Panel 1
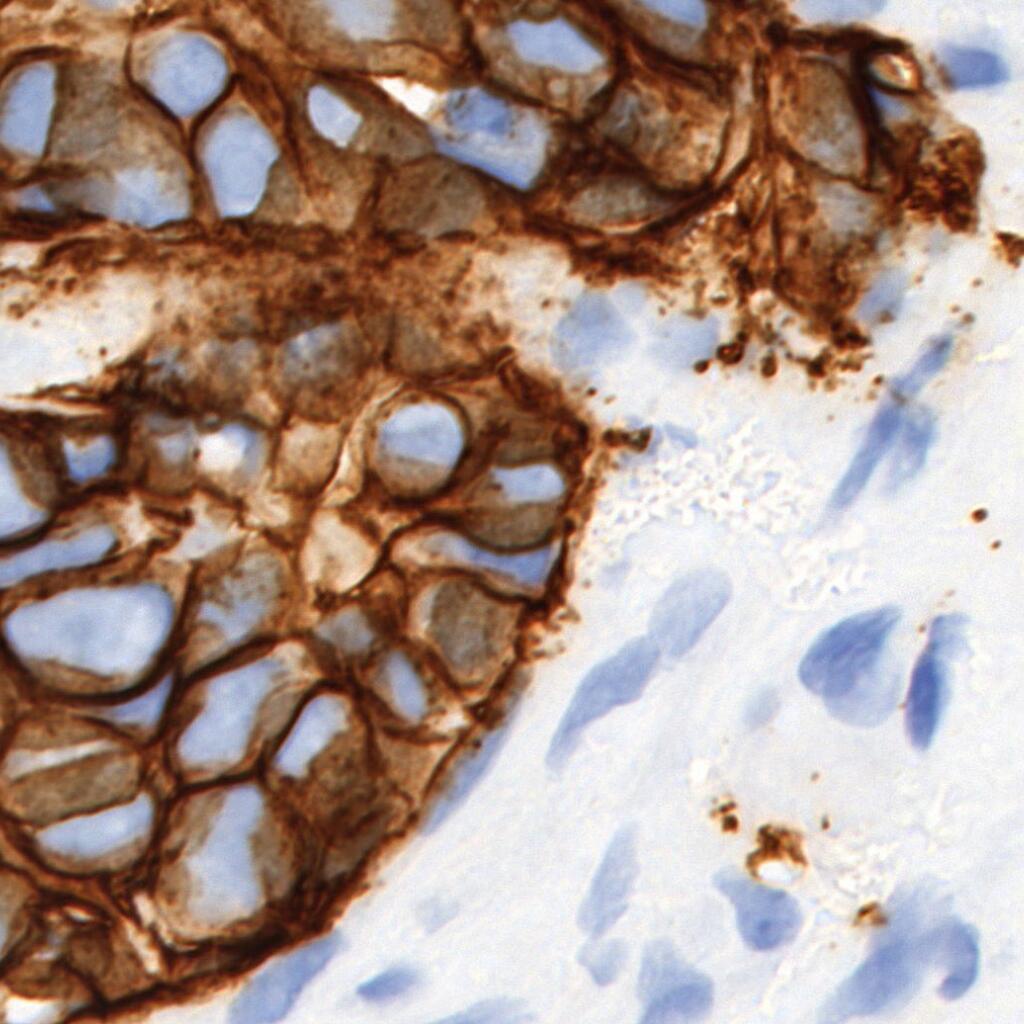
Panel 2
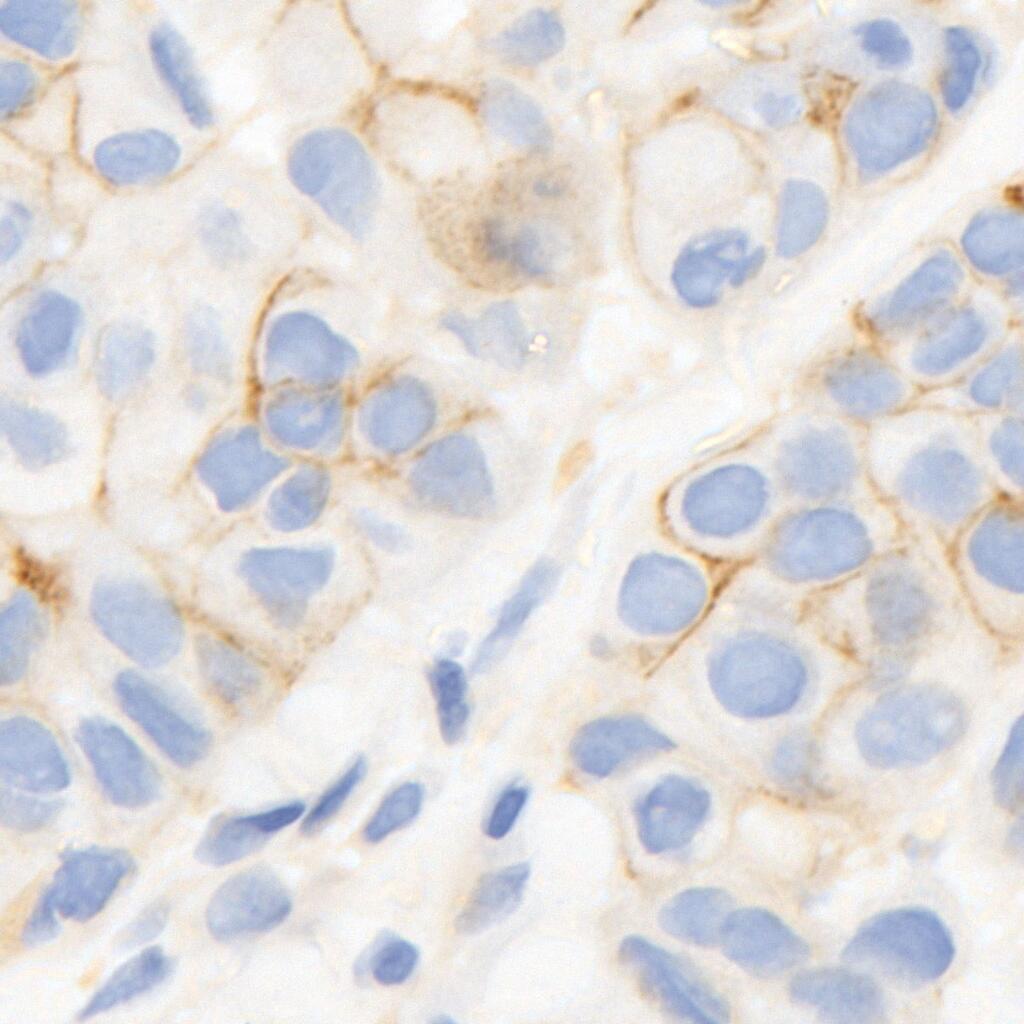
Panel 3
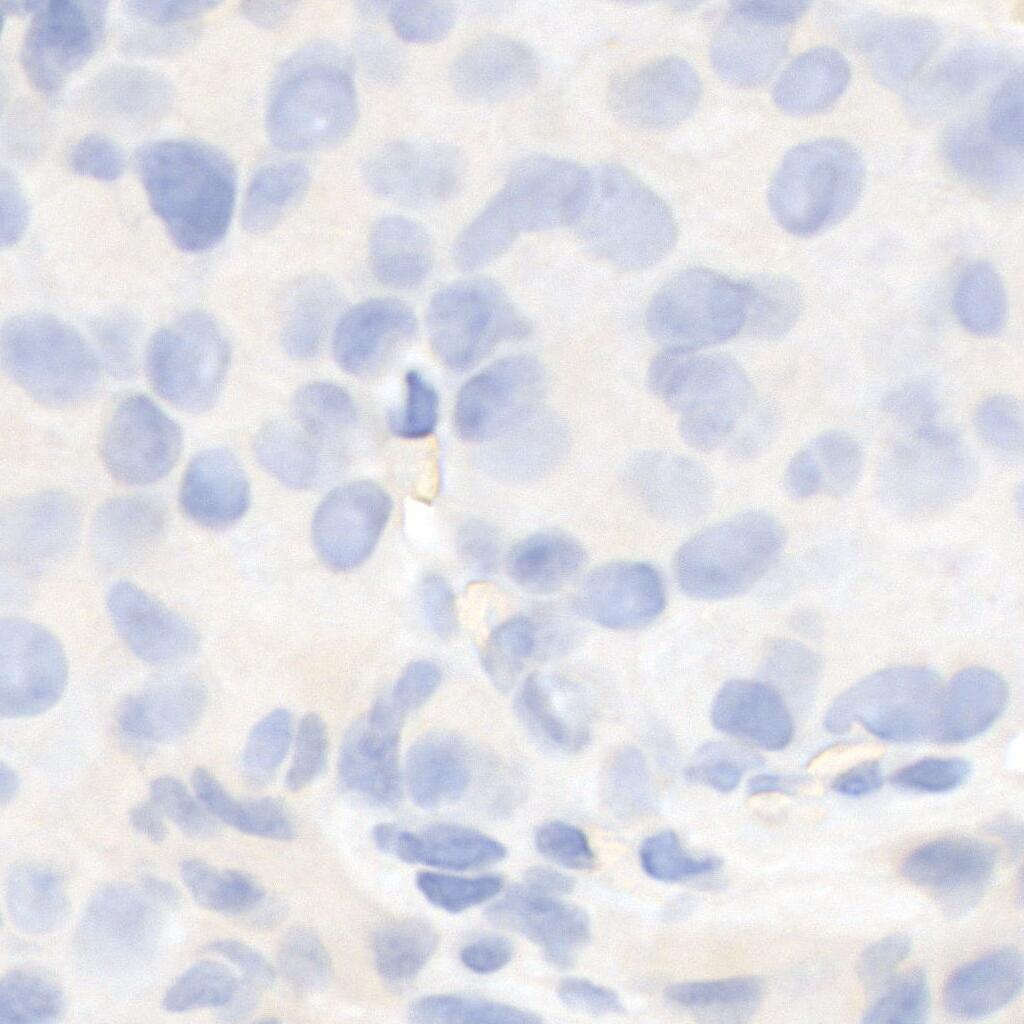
HER2 IHC of a breast tumor.
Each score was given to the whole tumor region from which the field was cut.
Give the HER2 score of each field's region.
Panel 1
HER2 score of the region: 3+, positive. This score means intense, complete circumferential membrane staining in over 10% of tumor cells.
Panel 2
IHC score of the tumor region: 1+, negative.
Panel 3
The region scores 0, which is negative.